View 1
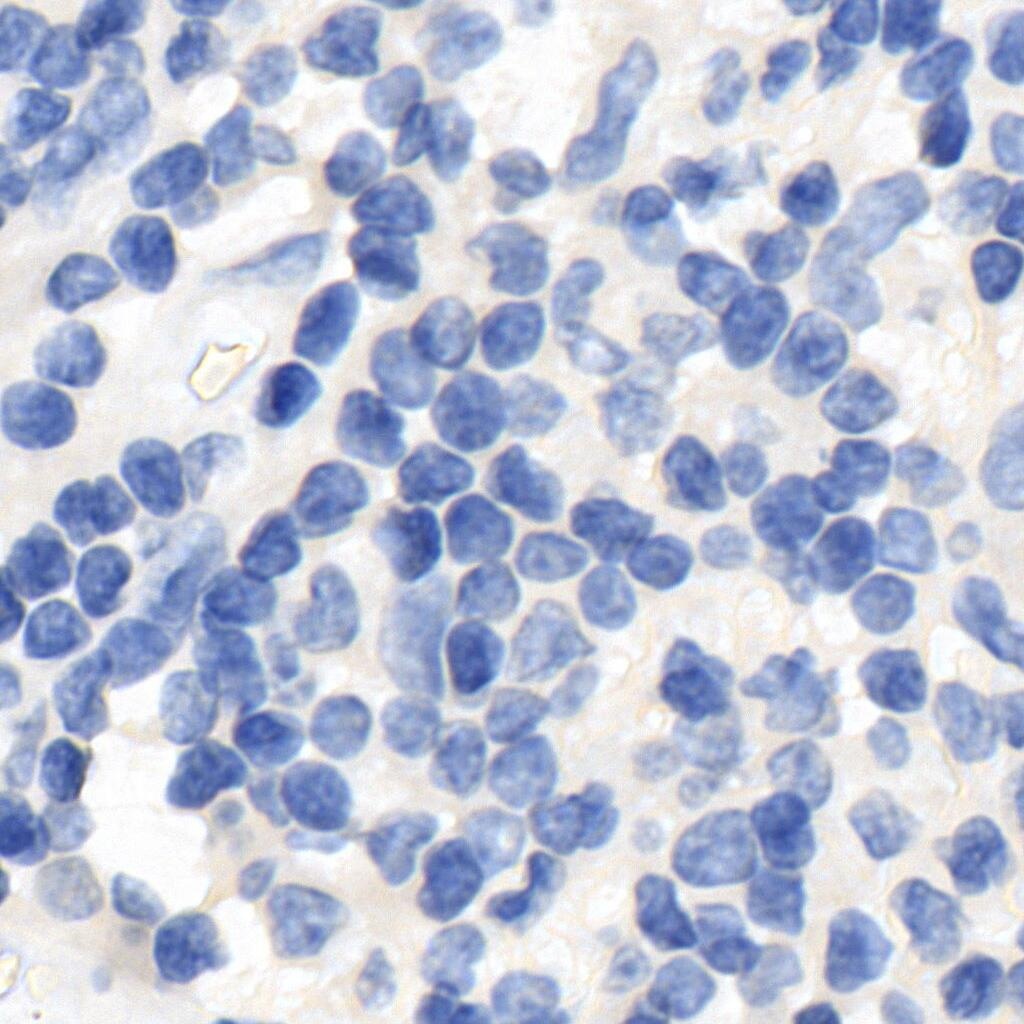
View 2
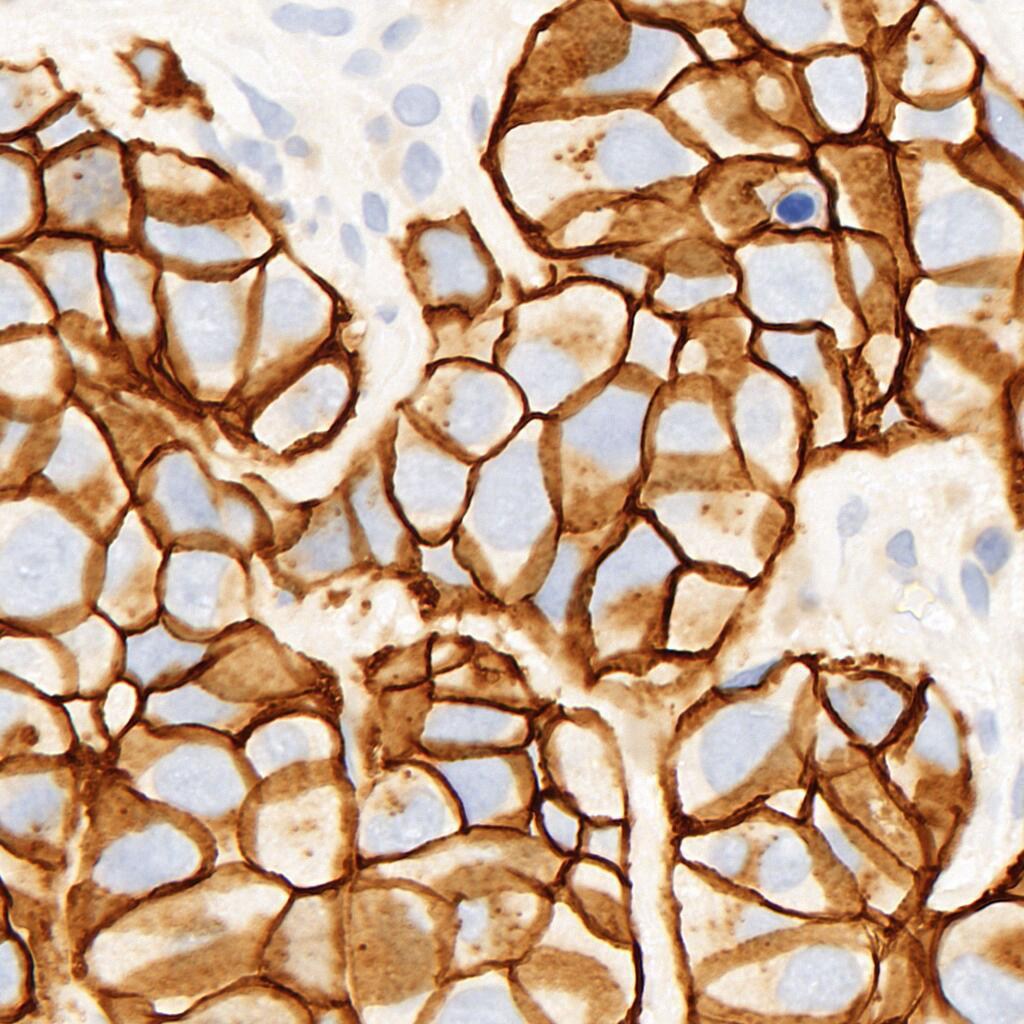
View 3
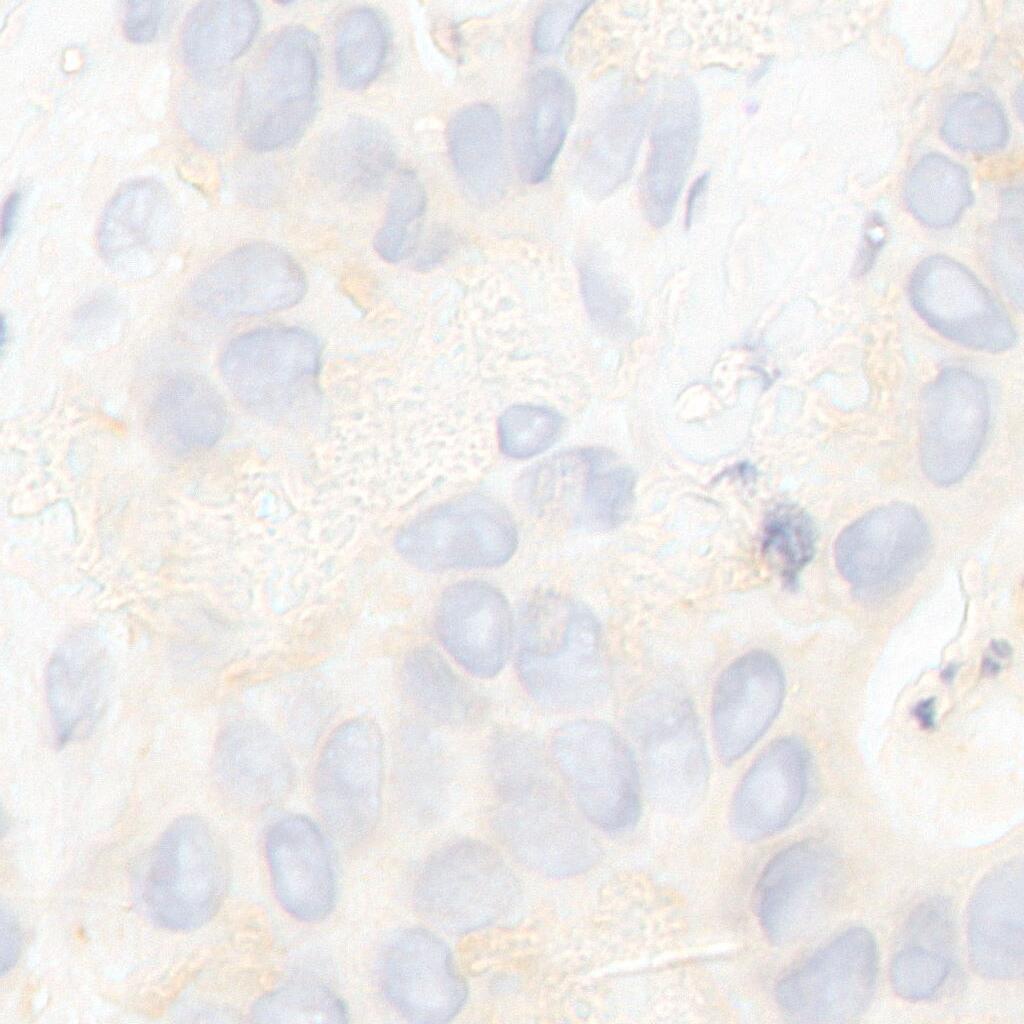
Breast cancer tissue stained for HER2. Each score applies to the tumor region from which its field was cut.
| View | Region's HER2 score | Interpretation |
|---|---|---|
| 1 | 0 | negative |
| 2 | 3+ | positive |
| 3 | 0 | negative |